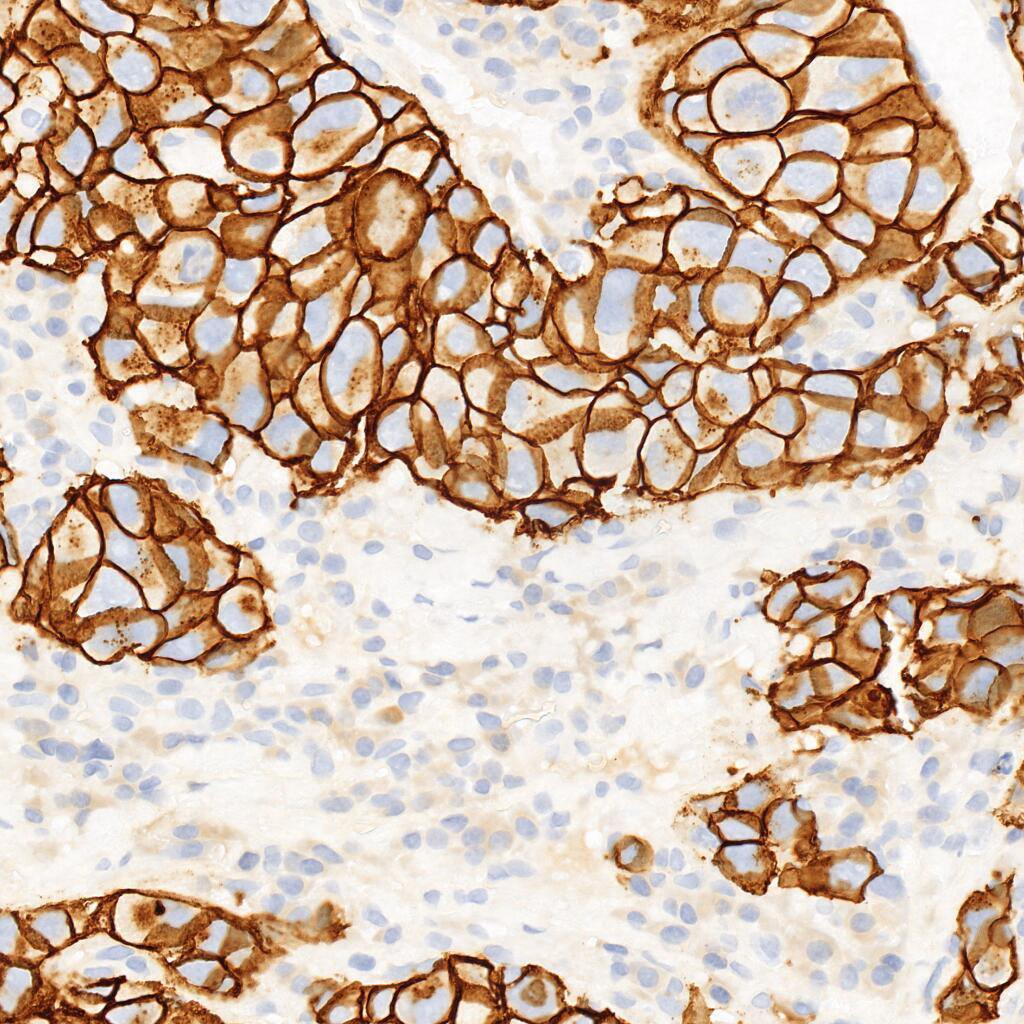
HER2 immunohistochemistry of breast cancer at high magnification.
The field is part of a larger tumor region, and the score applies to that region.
Region's HER2 IHC score: 3+ (positive).